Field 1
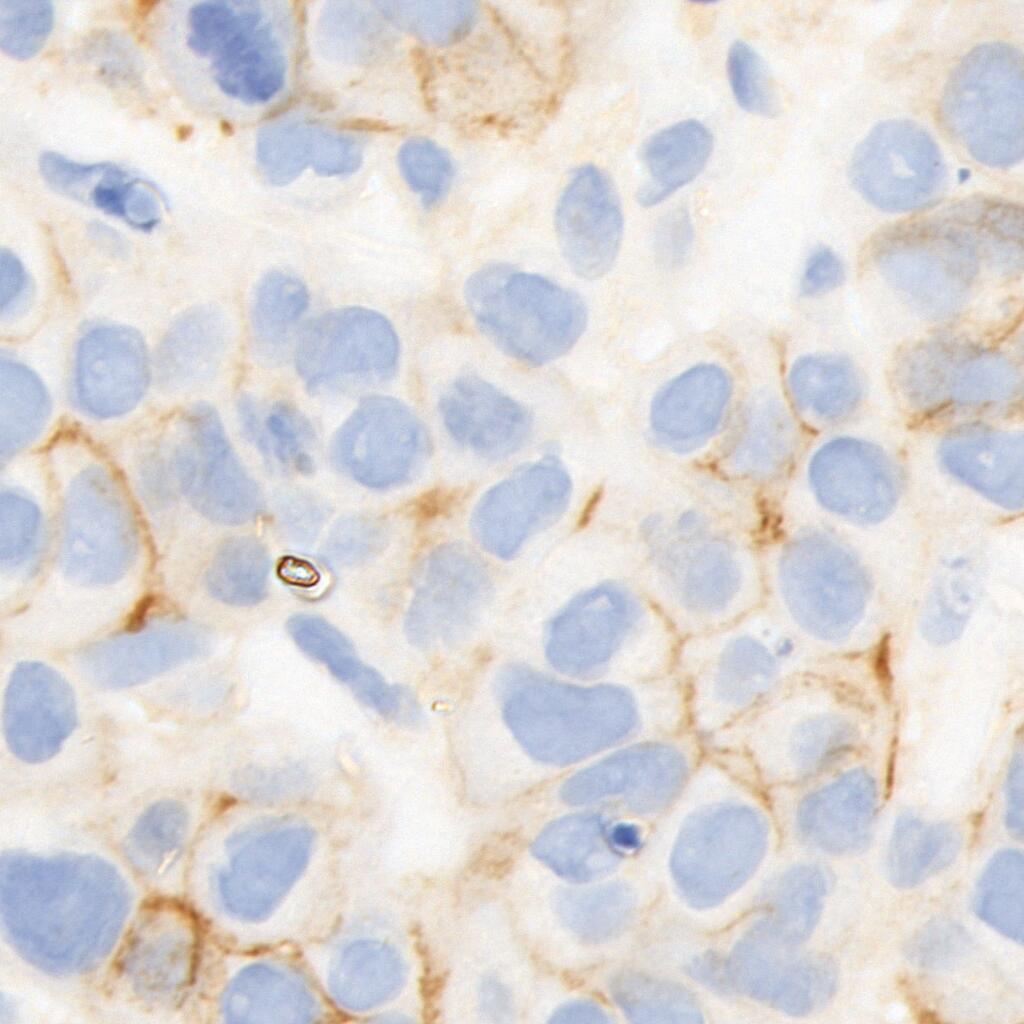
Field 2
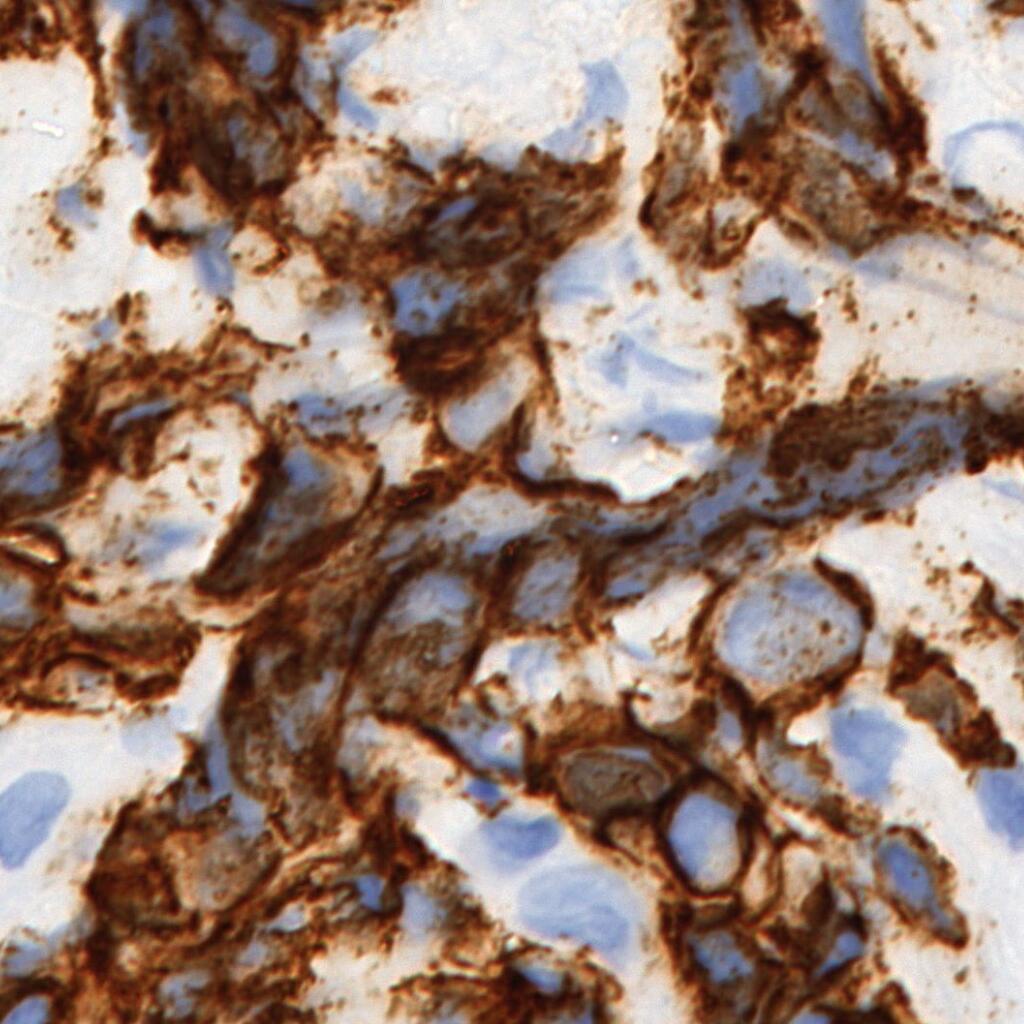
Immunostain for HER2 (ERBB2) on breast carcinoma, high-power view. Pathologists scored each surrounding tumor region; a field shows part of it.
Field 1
Region's HER2 IHC score: 1+
Interpretation: negative
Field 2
Region's HER2 IHC score: 3+
Interpretation: positive